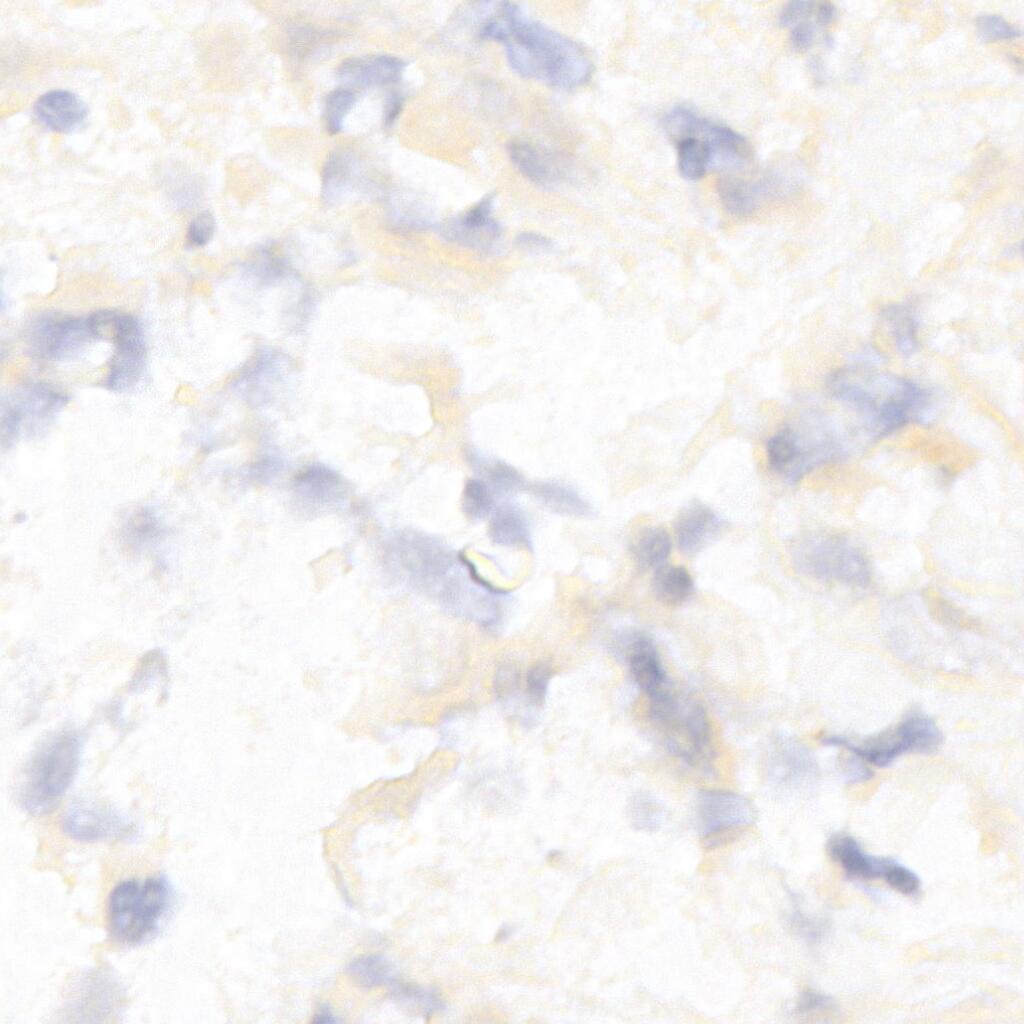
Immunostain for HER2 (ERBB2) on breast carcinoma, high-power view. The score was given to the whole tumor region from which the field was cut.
HER2 score of the region: 0 (negative).